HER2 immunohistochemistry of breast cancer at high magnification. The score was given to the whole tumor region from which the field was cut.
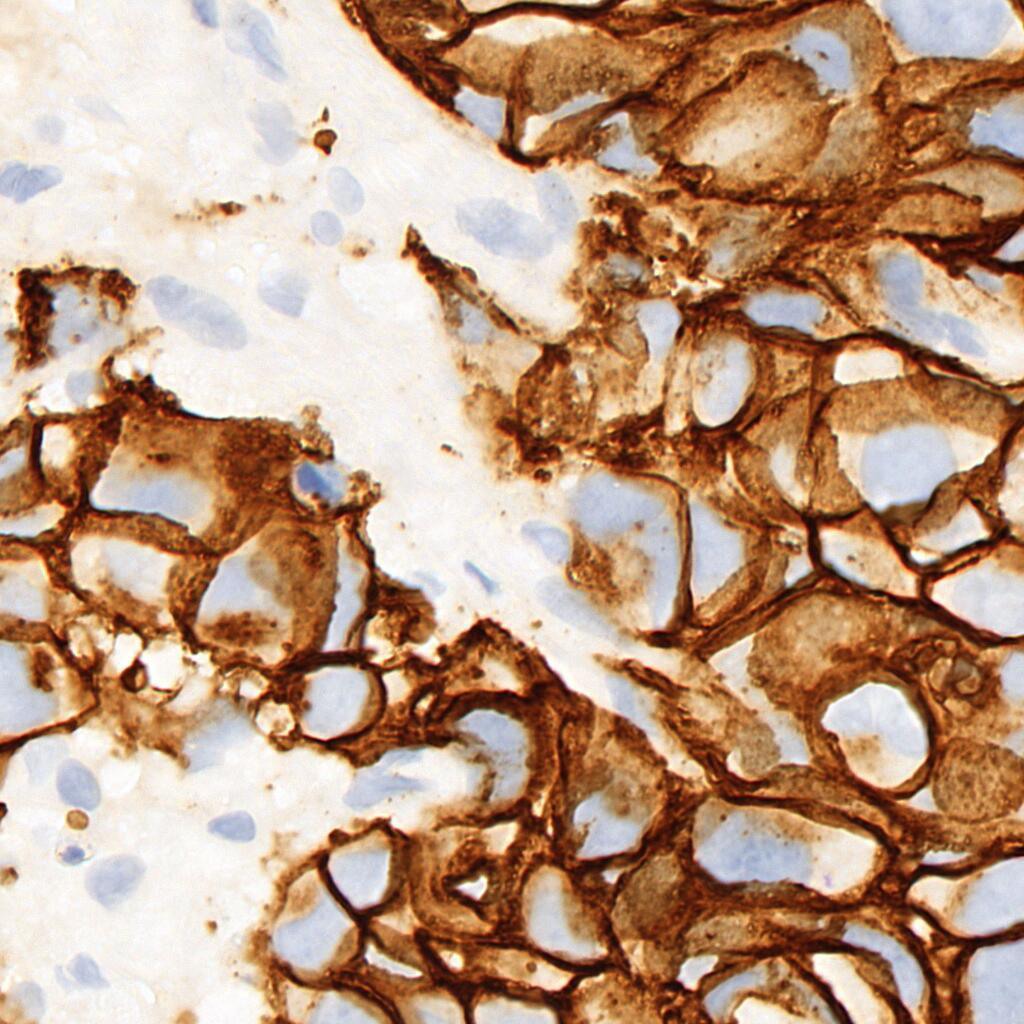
IHC score of the tumor region: 3+
Interpretation: positive